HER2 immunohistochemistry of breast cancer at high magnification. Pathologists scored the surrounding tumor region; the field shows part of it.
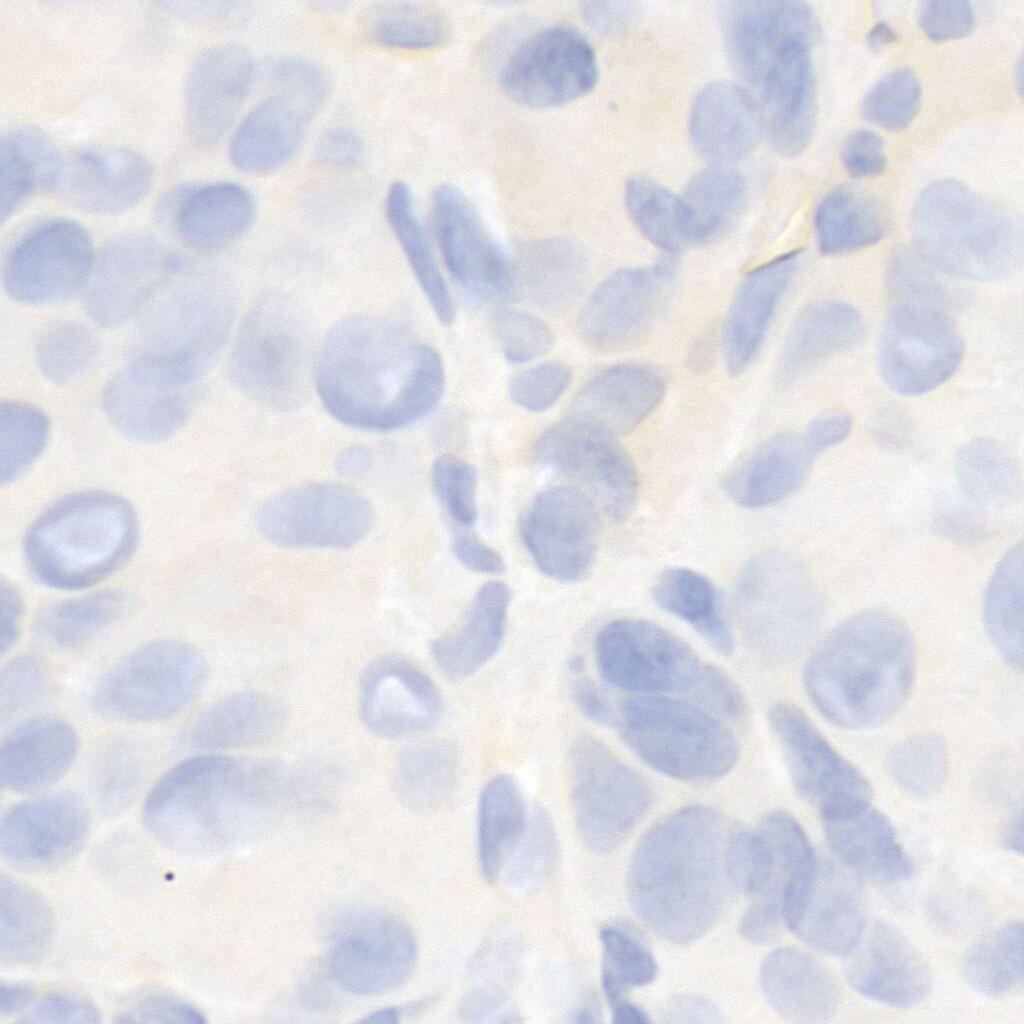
Region's HER2 IHC score: 0
Interpretation: negative